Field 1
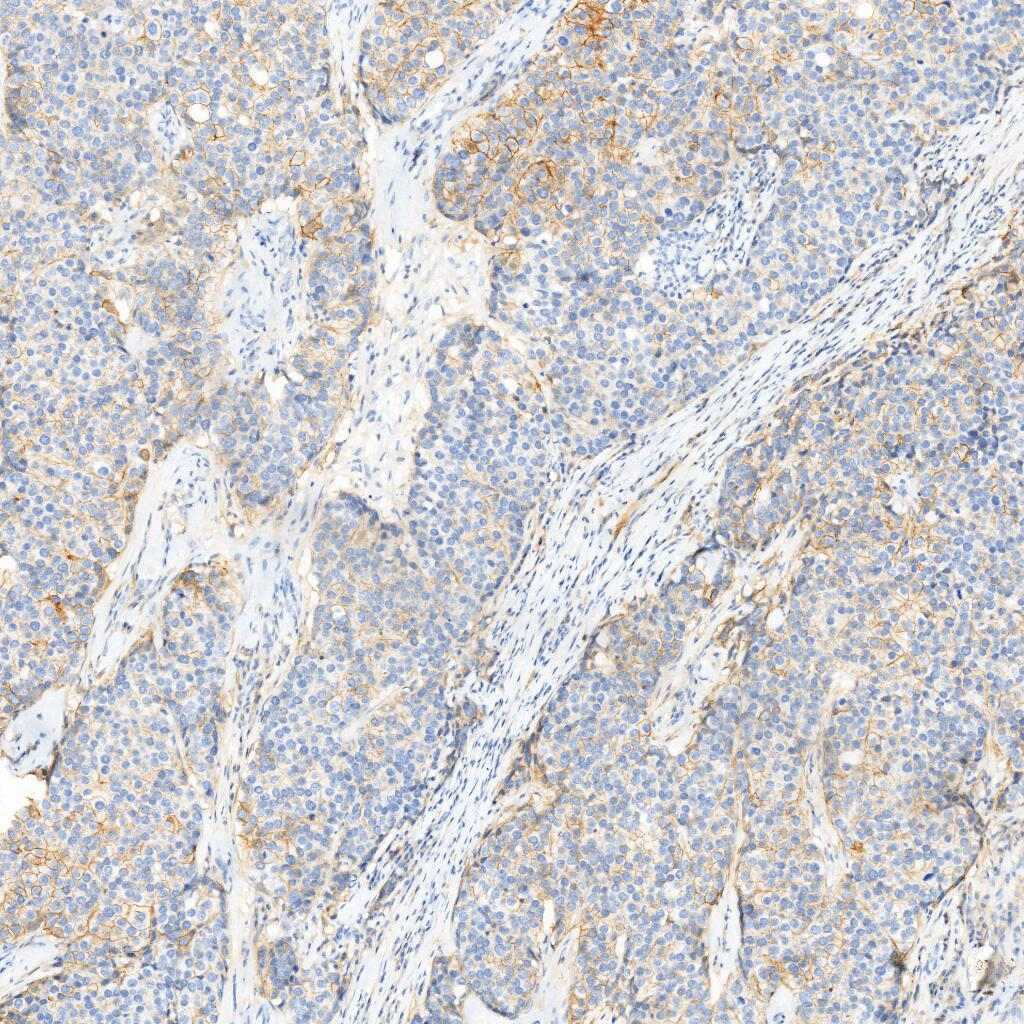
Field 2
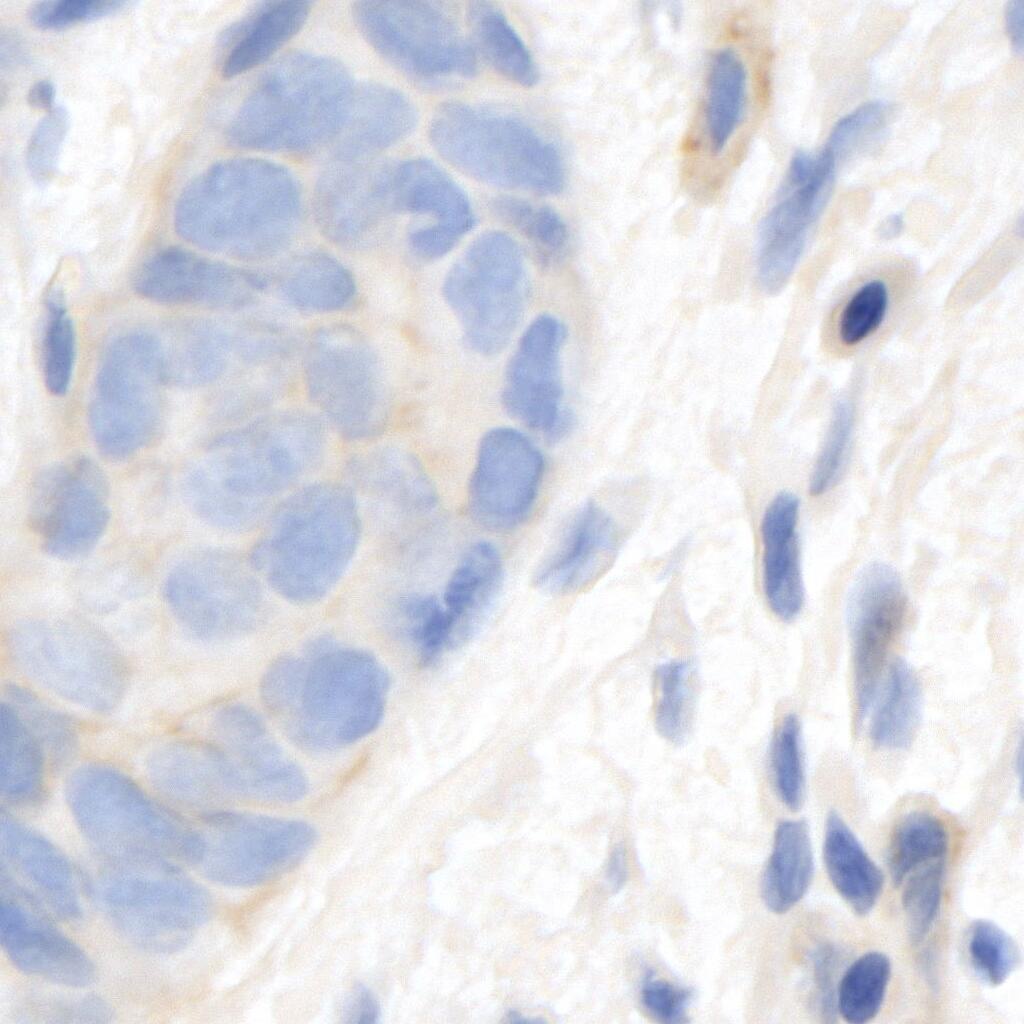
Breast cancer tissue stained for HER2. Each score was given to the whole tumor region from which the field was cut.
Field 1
The region scores 2+, which is equivocal. One field does not decide a patient's score, which is read over all tumor cells in the specimen.
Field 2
The region scores 1+, which is negative.